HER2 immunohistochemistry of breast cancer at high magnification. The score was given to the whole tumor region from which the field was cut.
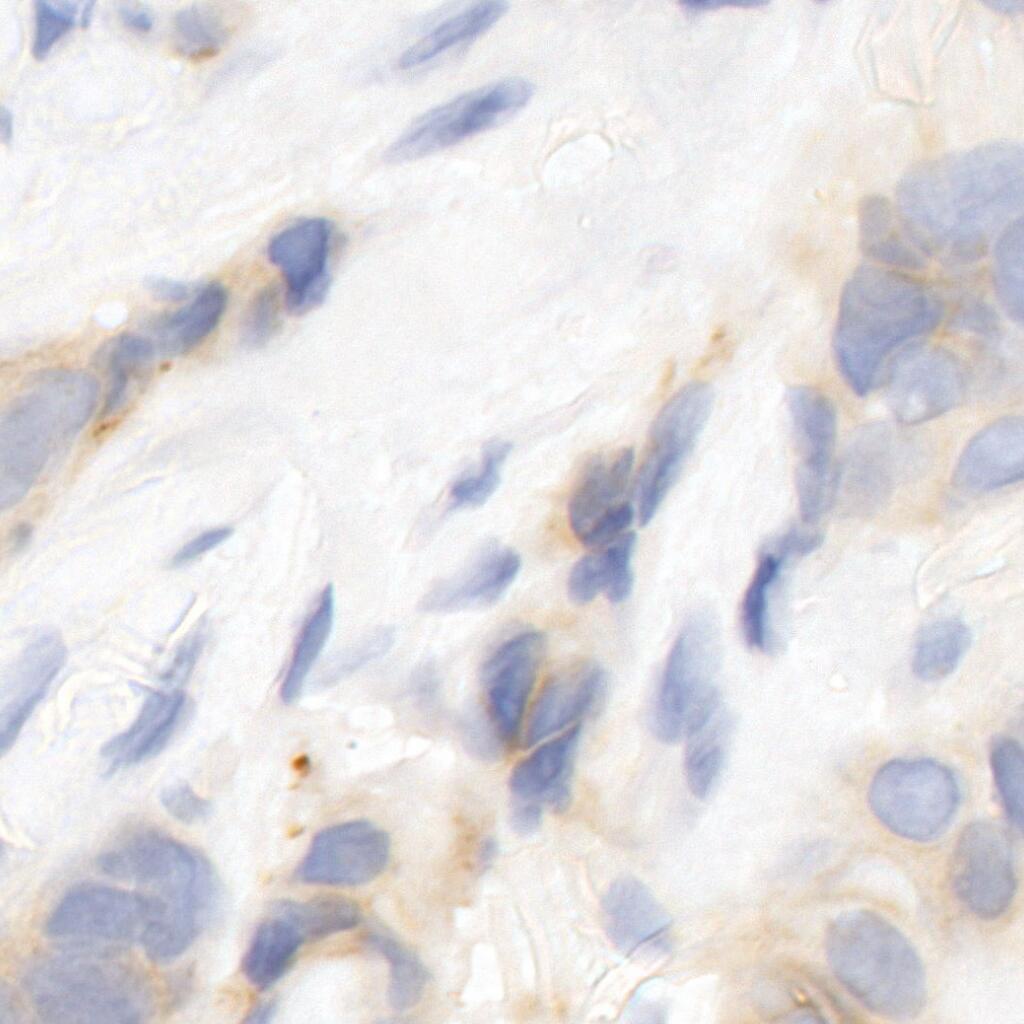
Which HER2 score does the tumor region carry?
The region scores 1+, which is negative.